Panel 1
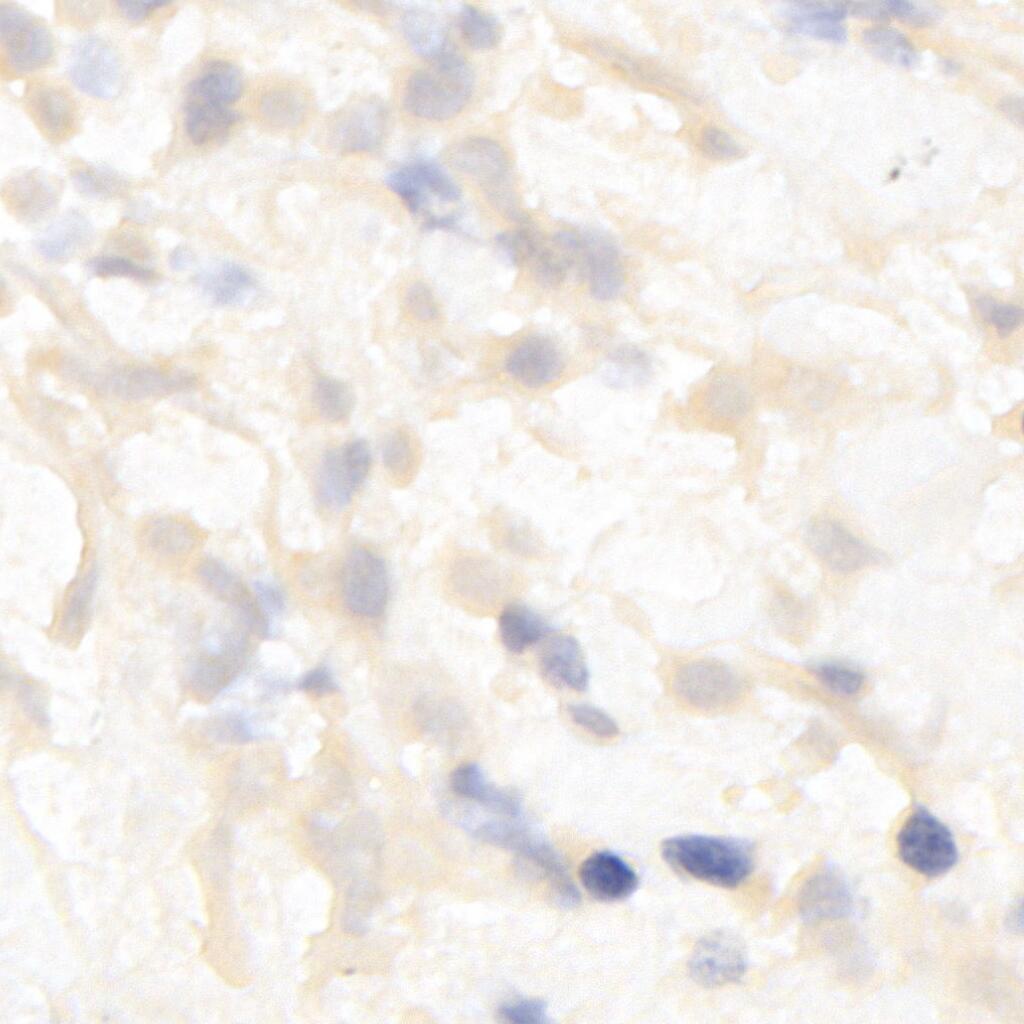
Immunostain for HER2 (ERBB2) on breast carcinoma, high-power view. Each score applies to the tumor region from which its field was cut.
Region's HER2 IHC score: 0
Interpretation: negative
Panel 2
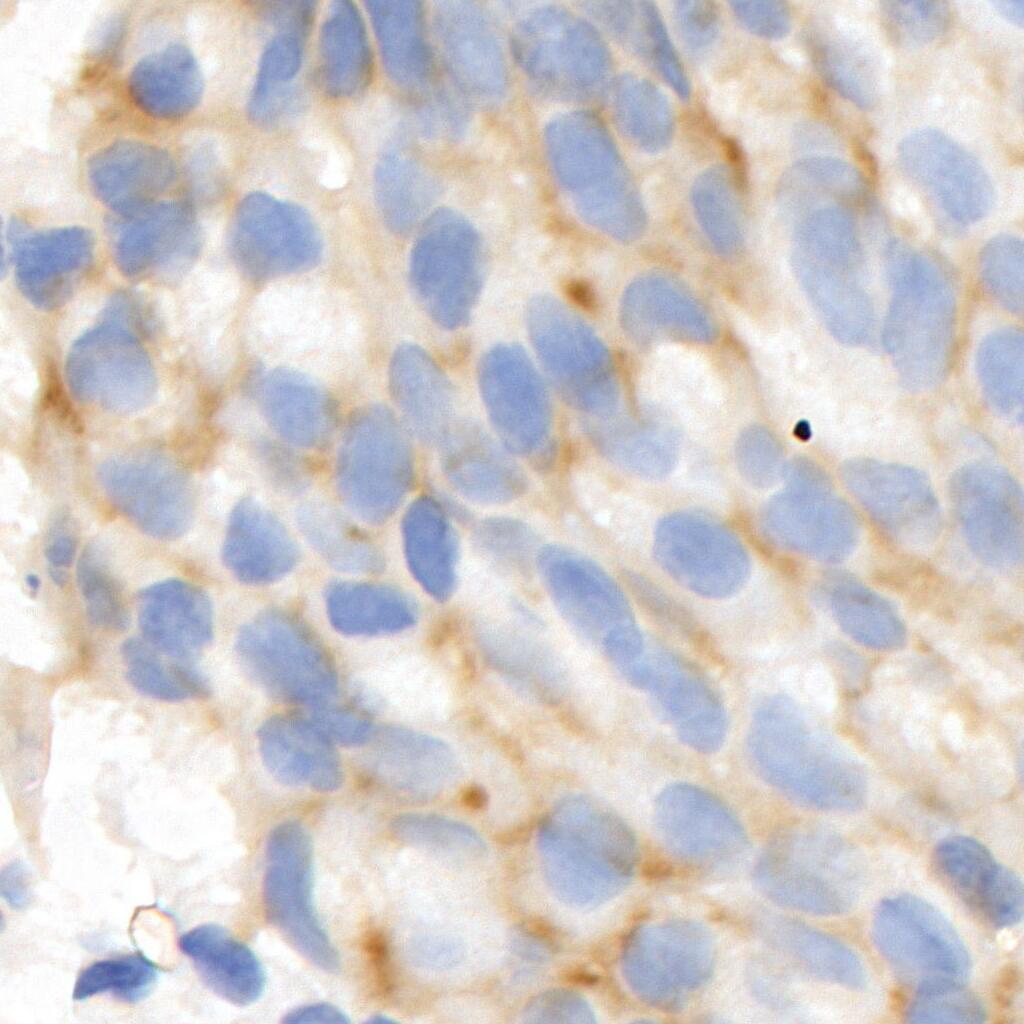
HER2 score of the region: 1+
Interpretation: negative
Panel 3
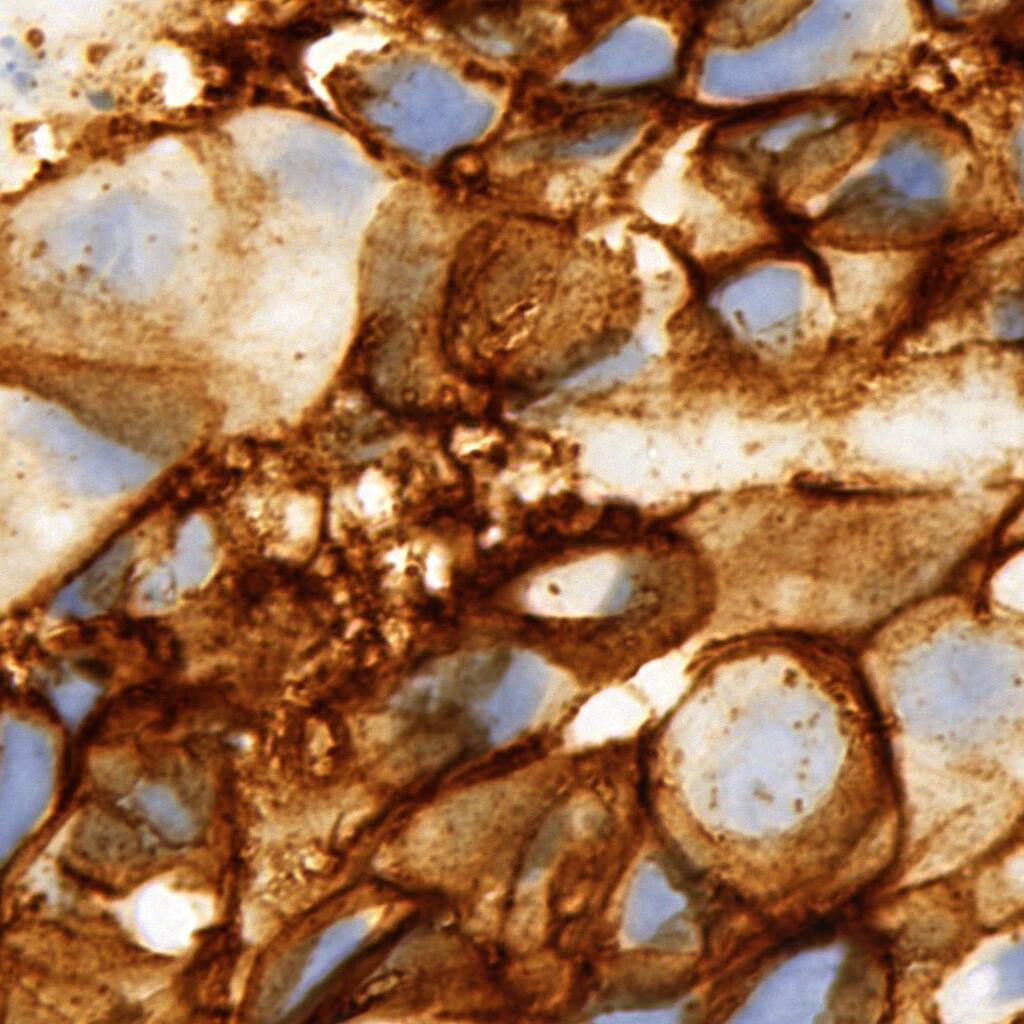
IHC score of the tumor region: 3+
Interpretation: positive